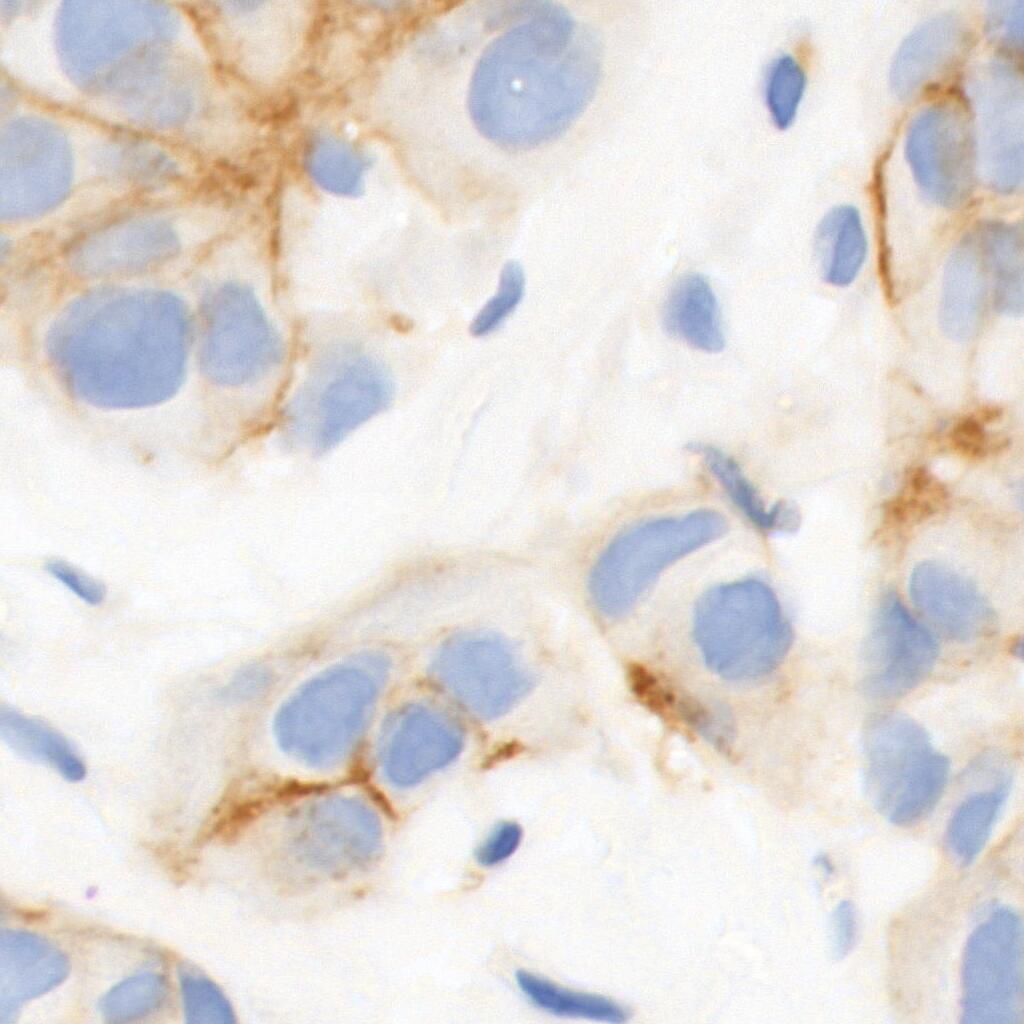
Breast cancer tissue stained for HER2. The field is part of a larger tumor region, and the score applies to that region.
IHC score of the tumor region: 1+
Interpretation: negative